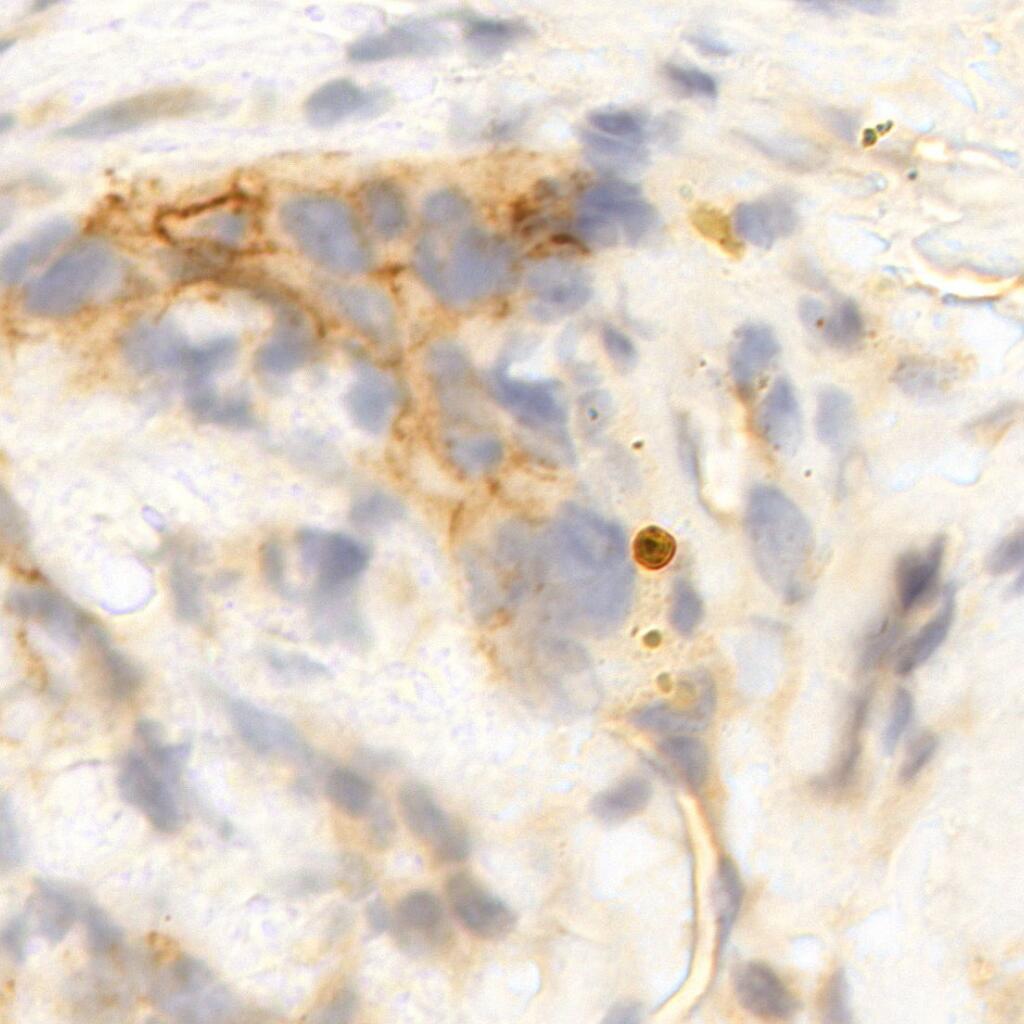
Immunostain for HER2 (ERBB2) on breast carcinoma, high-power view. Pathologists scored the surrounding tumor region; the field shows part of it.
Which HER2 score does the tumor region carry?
Region's HER2 IHC score: 1+ (negative).